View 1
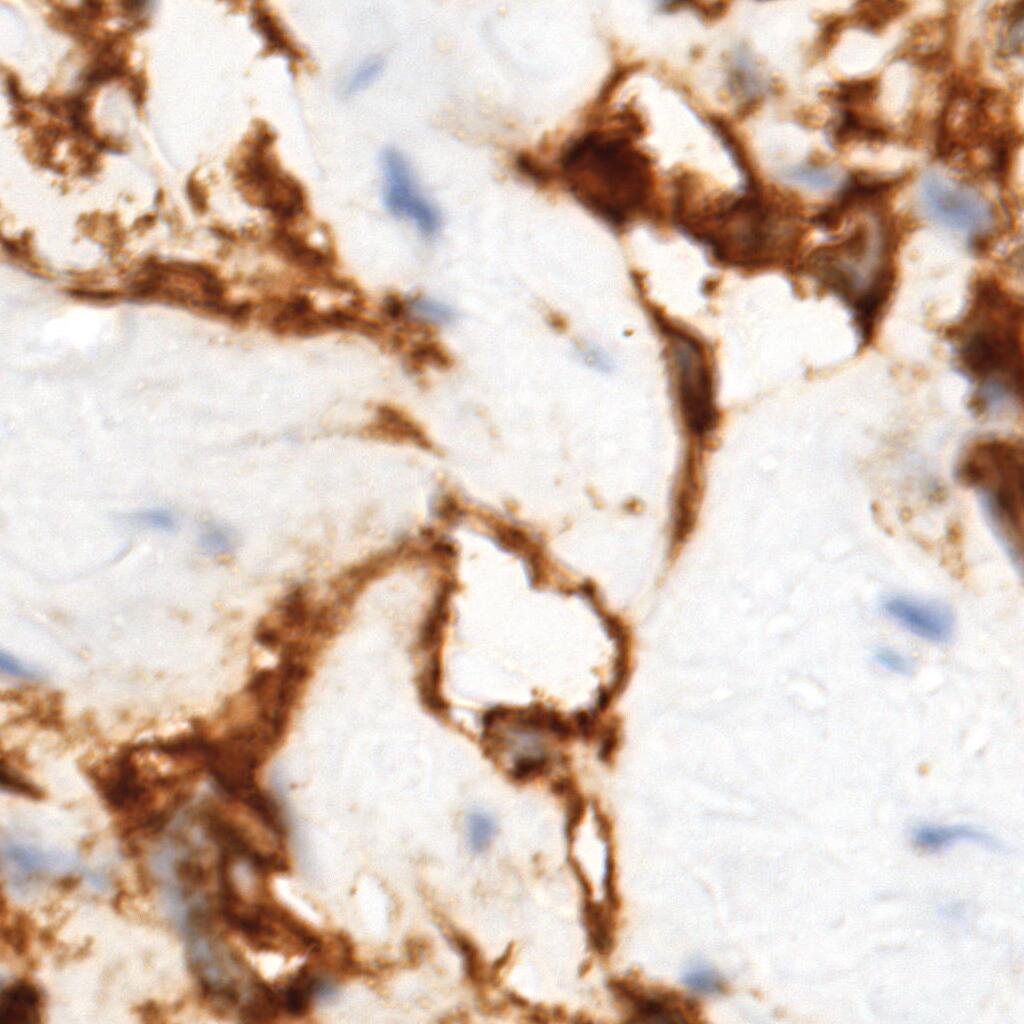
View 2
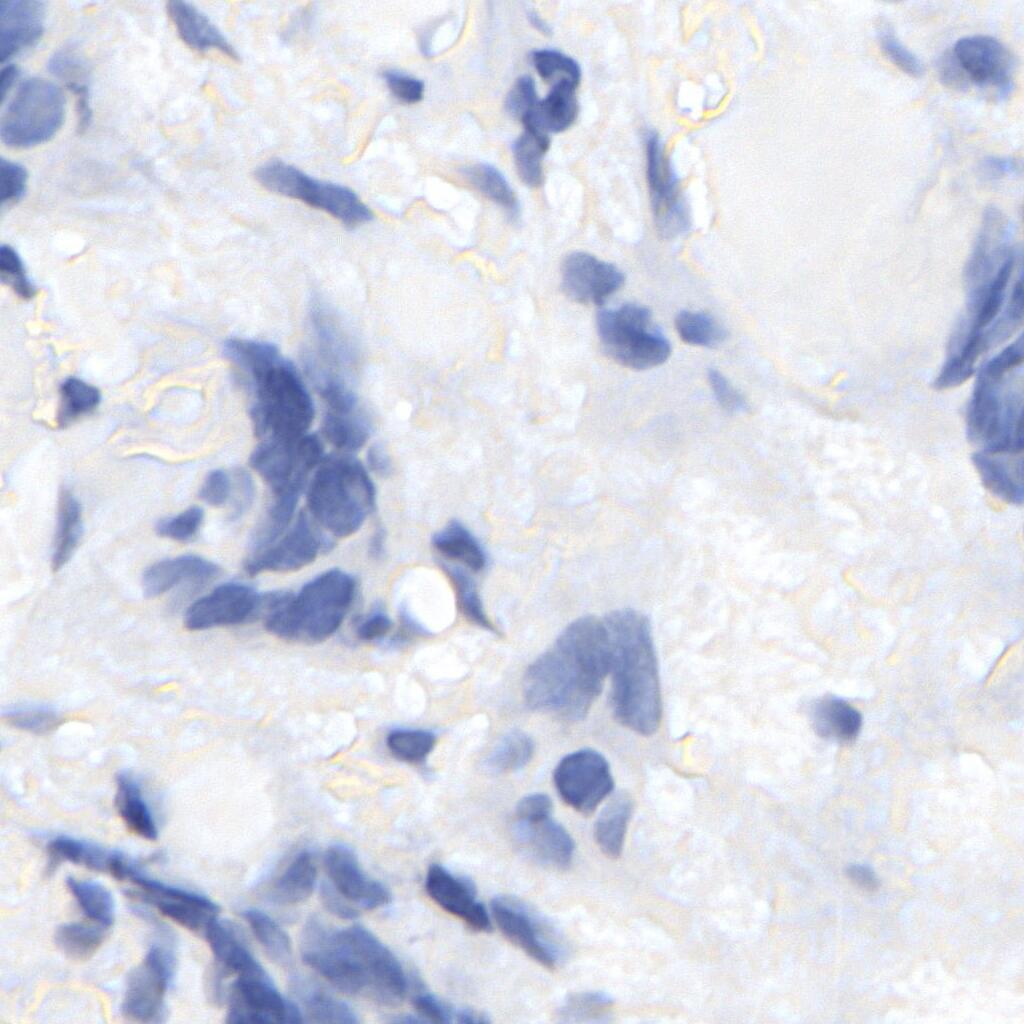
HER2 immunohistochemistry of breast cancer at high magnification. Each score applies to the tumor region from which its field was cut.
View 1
HER2 score of the region: 3+ (positive).
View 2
Region's HER2 IHC score: 0 (negative).